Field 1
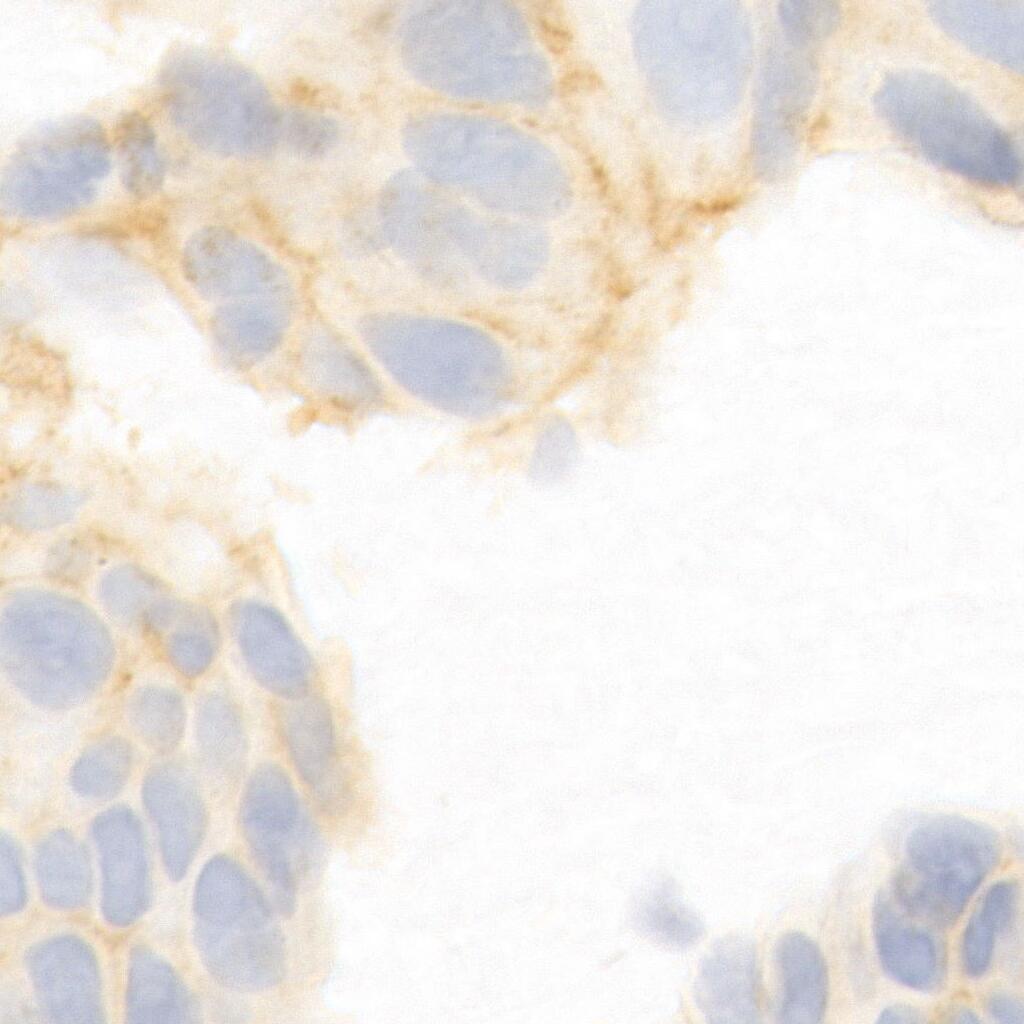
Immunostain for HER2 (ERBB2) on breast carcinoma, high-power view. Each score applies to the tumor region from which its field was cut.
Region's HER2 IHC score: 1+, negative. This score means faint or weak, incomplete membrane staining.
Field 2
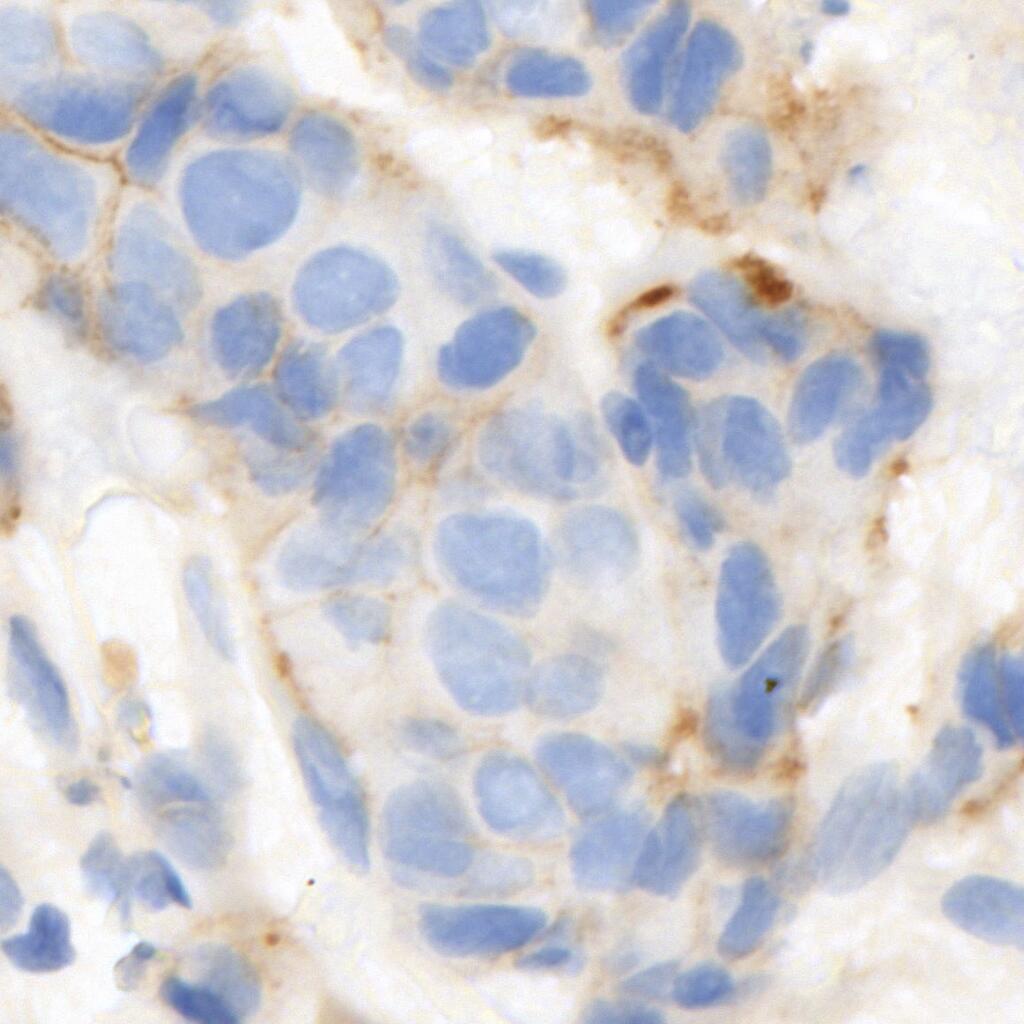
The region scores 1+, a score defined as faint or weak, incomplete membrane staining. The result is negative.
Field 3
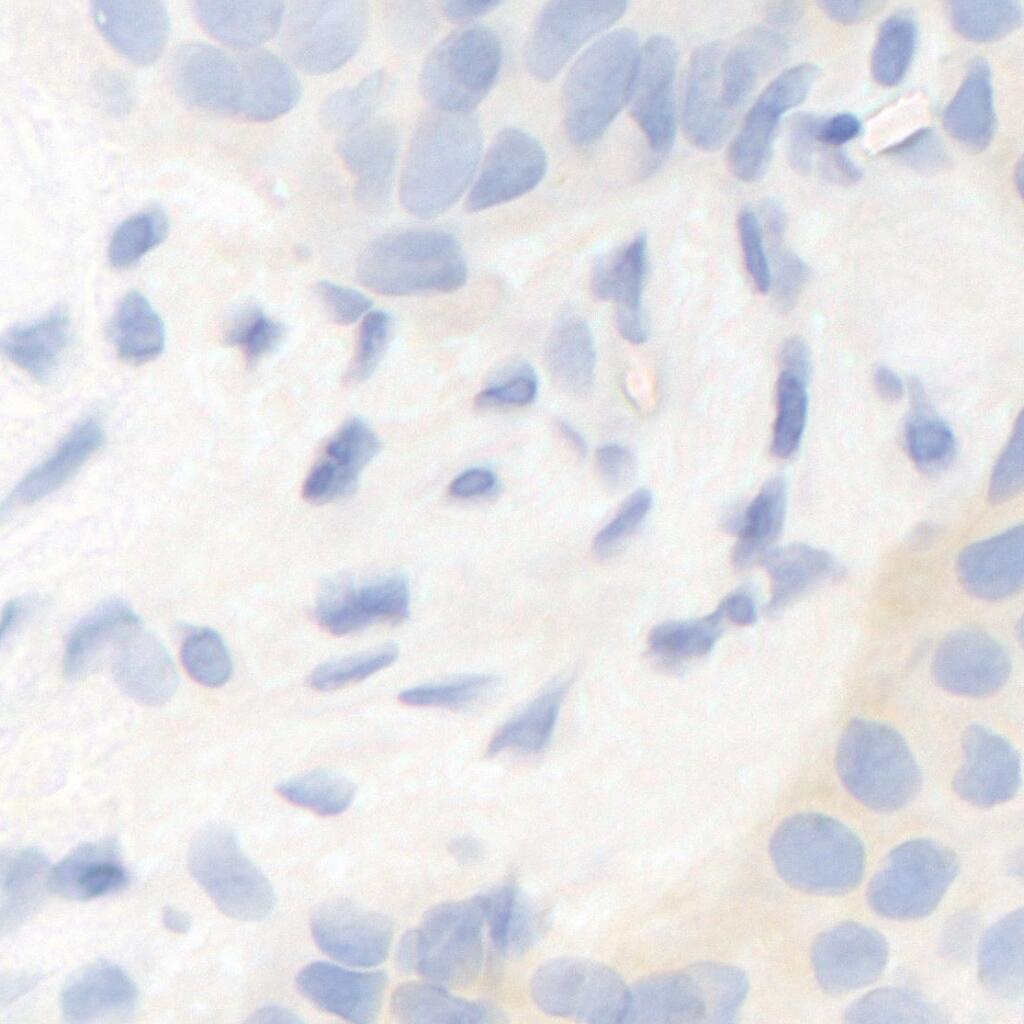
Region's HER2 IHC score: 0, negative.